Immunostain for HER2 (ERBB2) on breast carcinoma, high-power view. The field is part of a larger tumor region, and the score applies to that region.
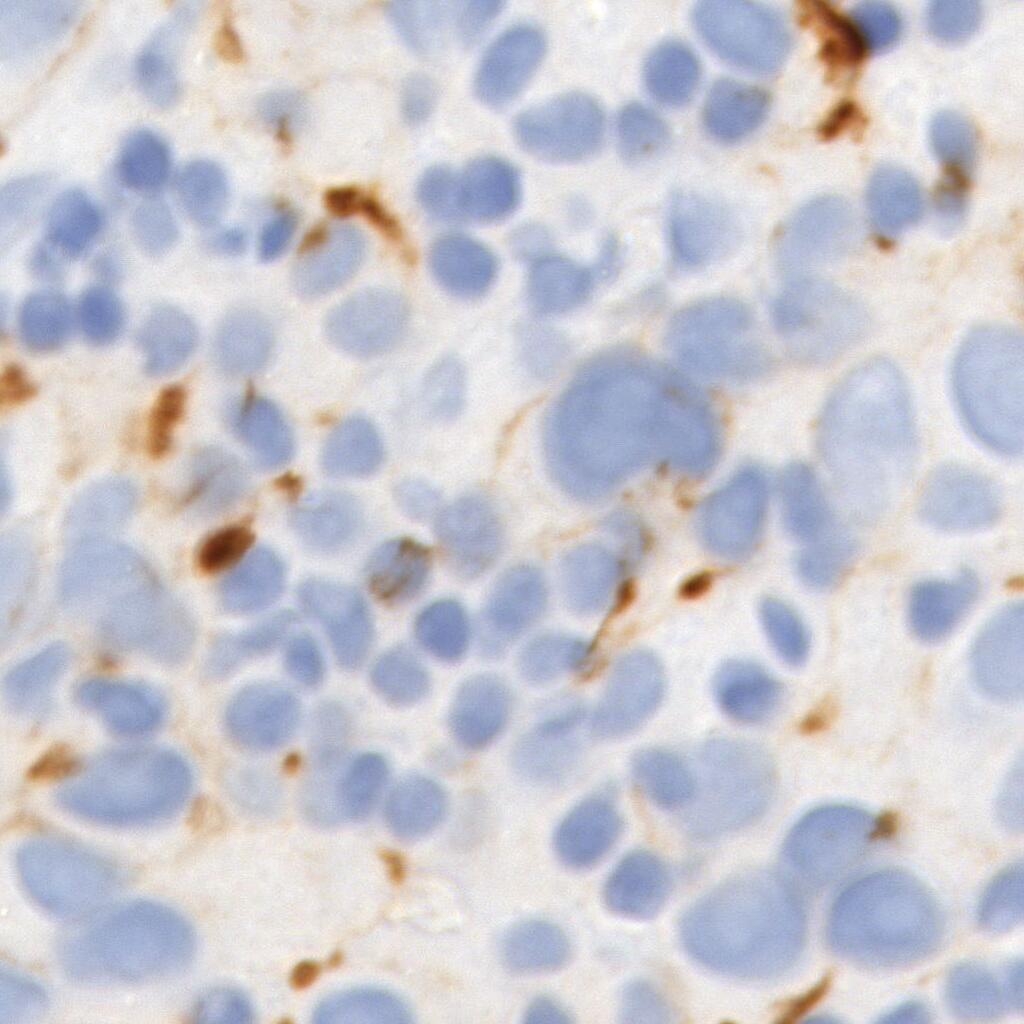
HER2 score of the region: 1+, negative.